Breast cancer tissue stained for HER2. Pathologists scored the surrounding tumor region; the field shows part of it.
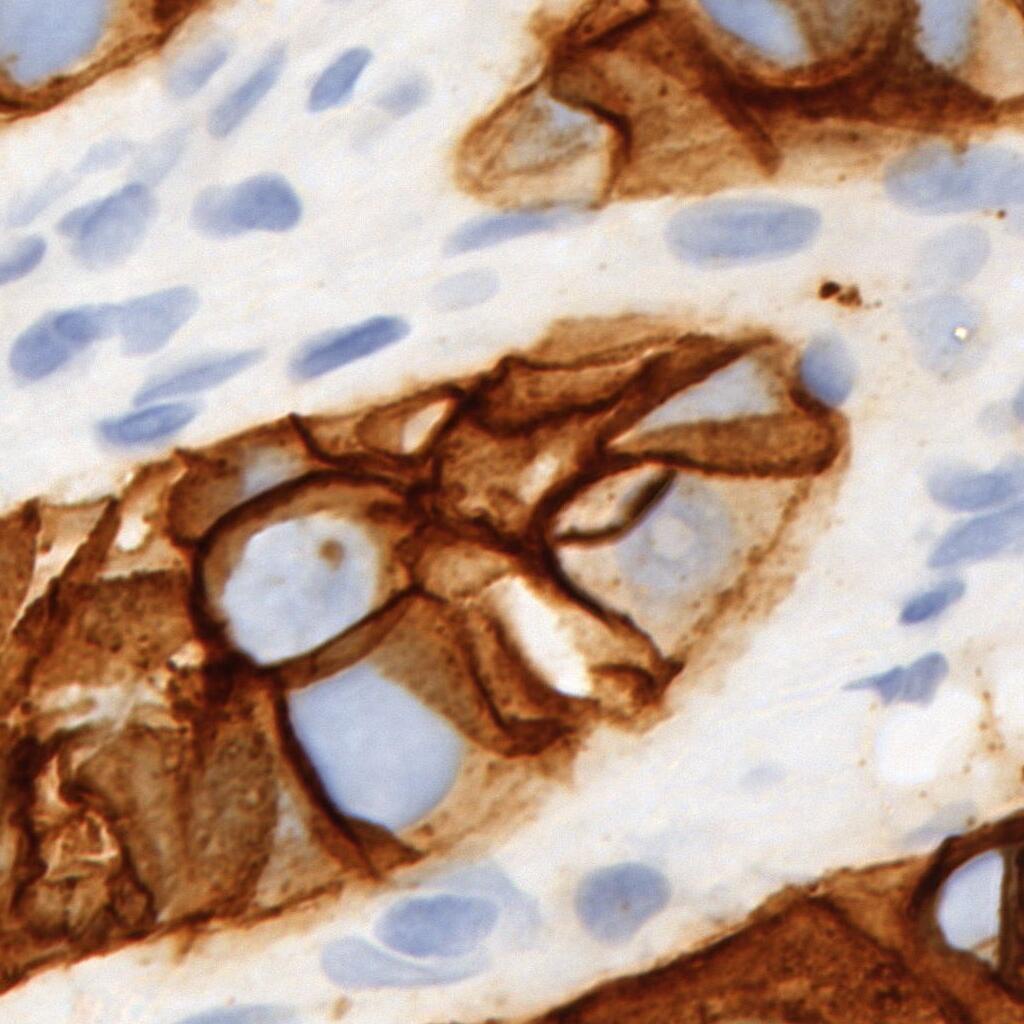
Region's HER2 IHC score: 3+
Interpretation: positive